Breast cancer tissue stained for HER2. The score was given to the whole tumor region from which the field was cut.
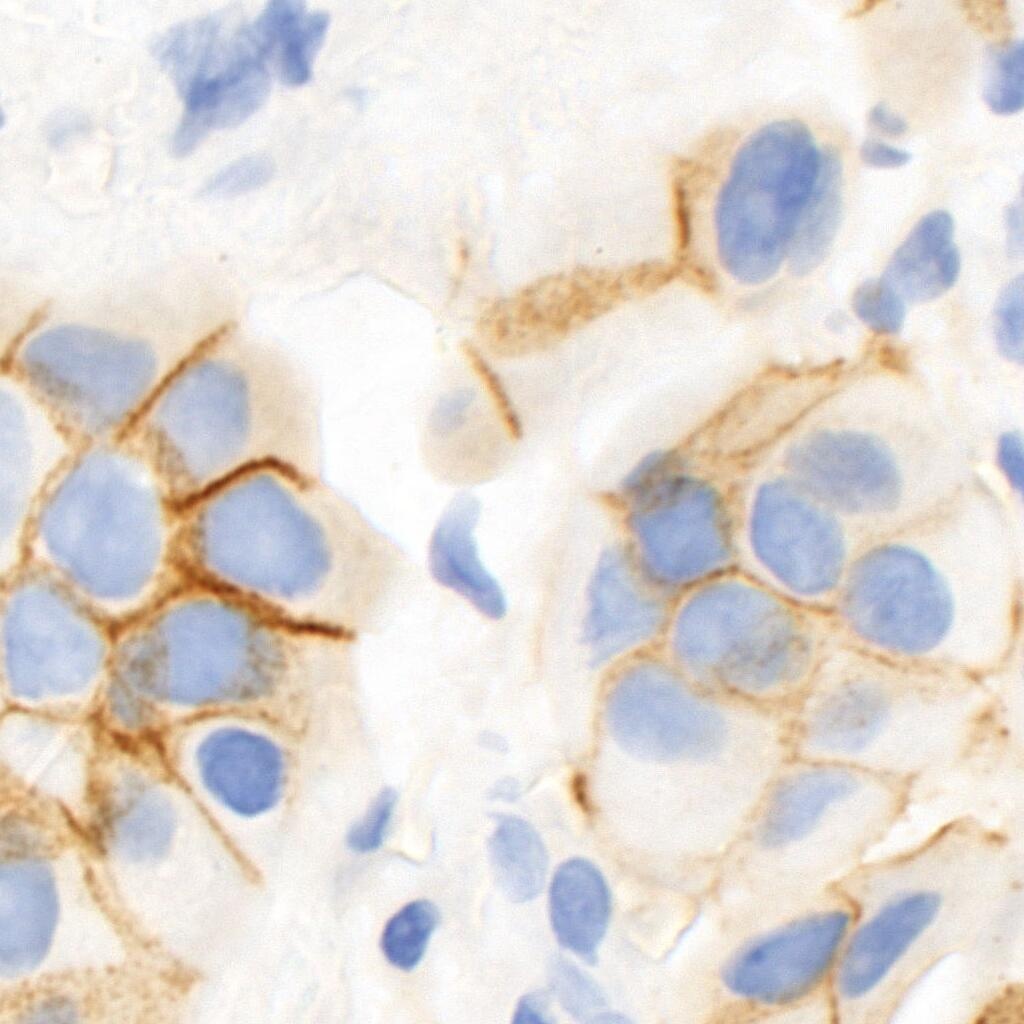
Region's HER2 IHC score: 2+
Interpretation: equivocal. In situ hybridization is needed.